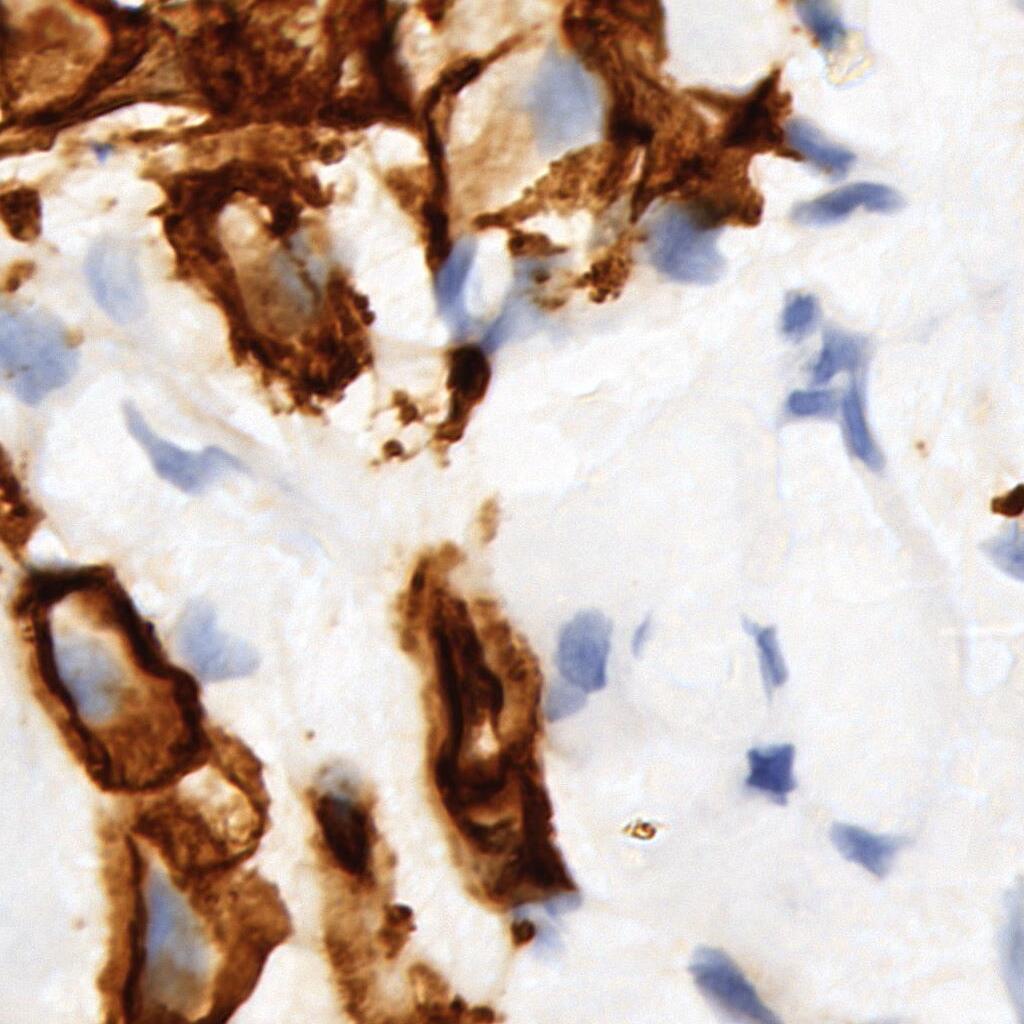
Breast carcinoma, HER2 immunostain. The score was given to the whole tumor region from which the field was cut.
HER2 score of the region: 3+ (positive).